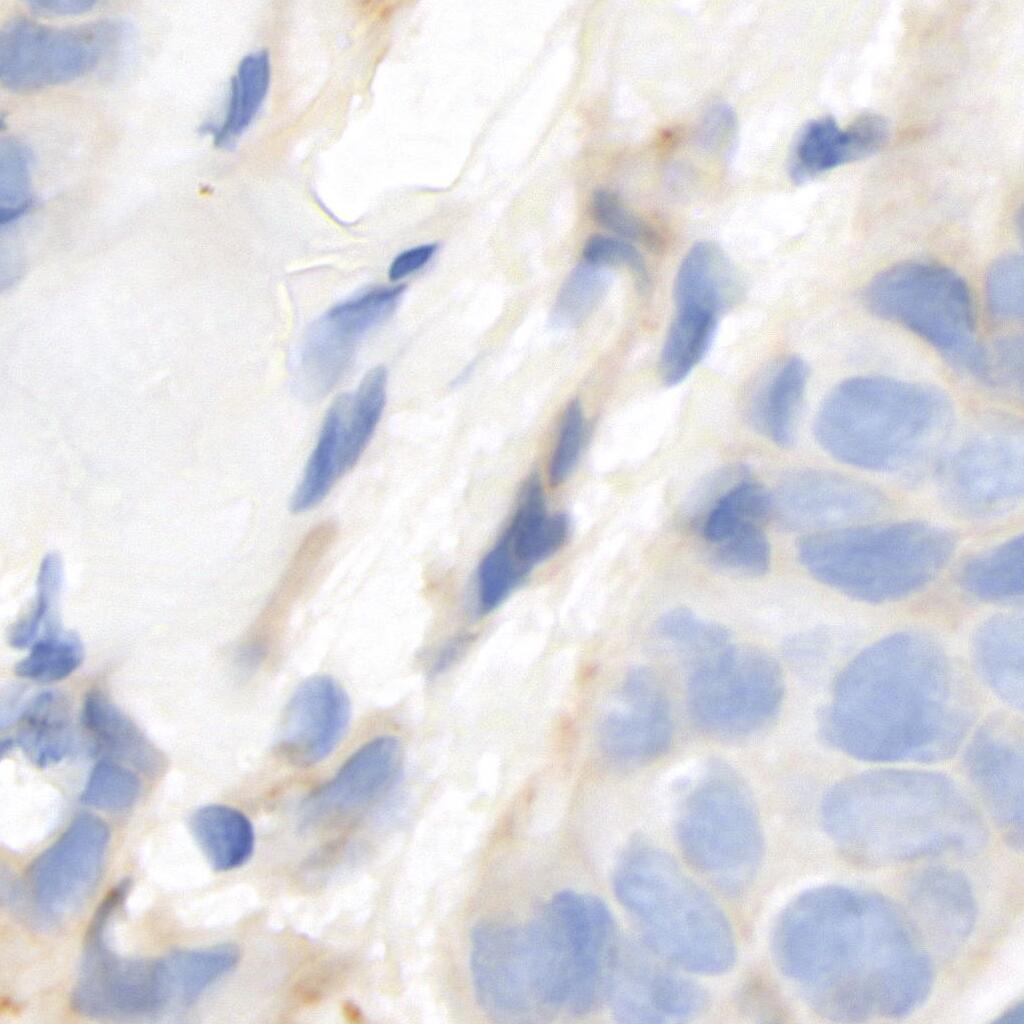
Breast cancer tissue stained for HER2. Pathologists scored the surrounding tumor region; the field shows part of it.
Region's HER2 IHC score: 1+
Interpretation: negative